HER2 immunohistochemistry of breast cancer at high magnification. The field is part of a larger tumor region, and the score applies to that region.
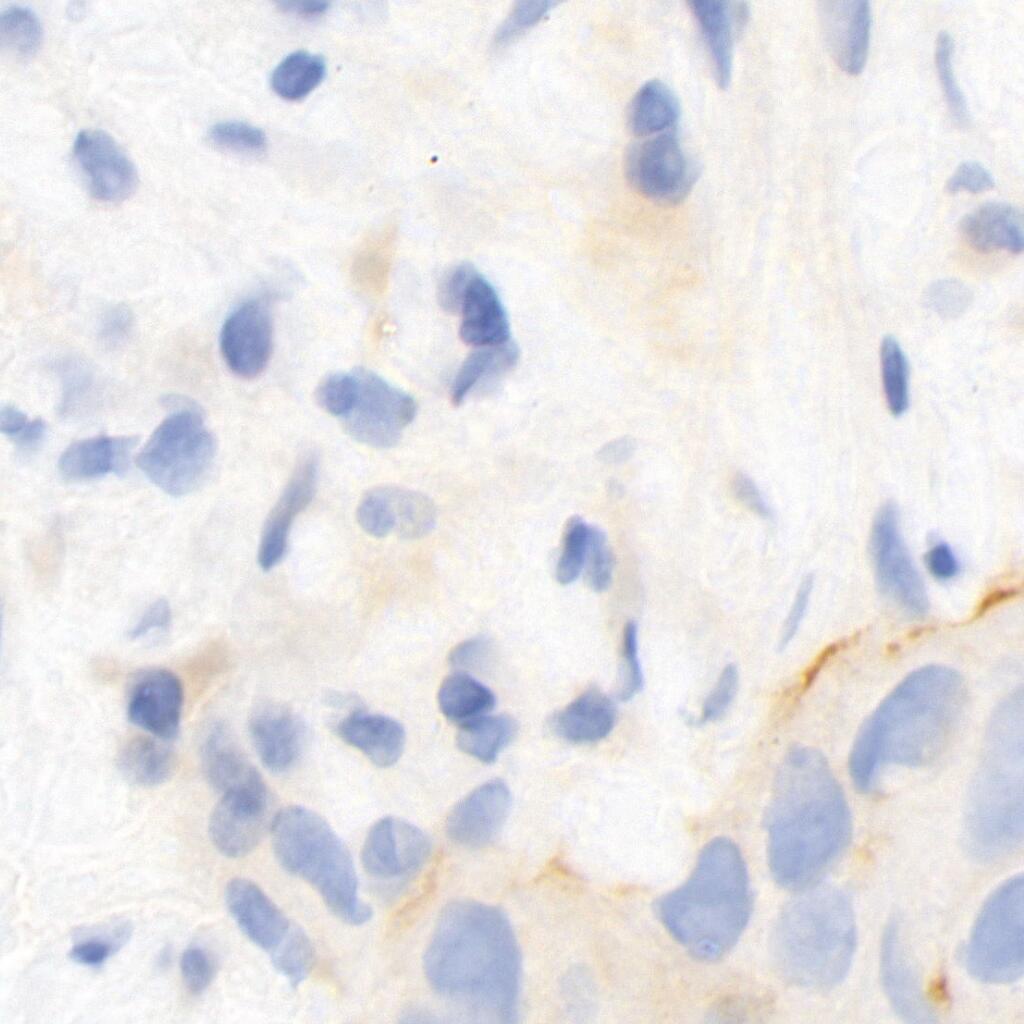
HER2 score of the region: 0
Interpretation: negative